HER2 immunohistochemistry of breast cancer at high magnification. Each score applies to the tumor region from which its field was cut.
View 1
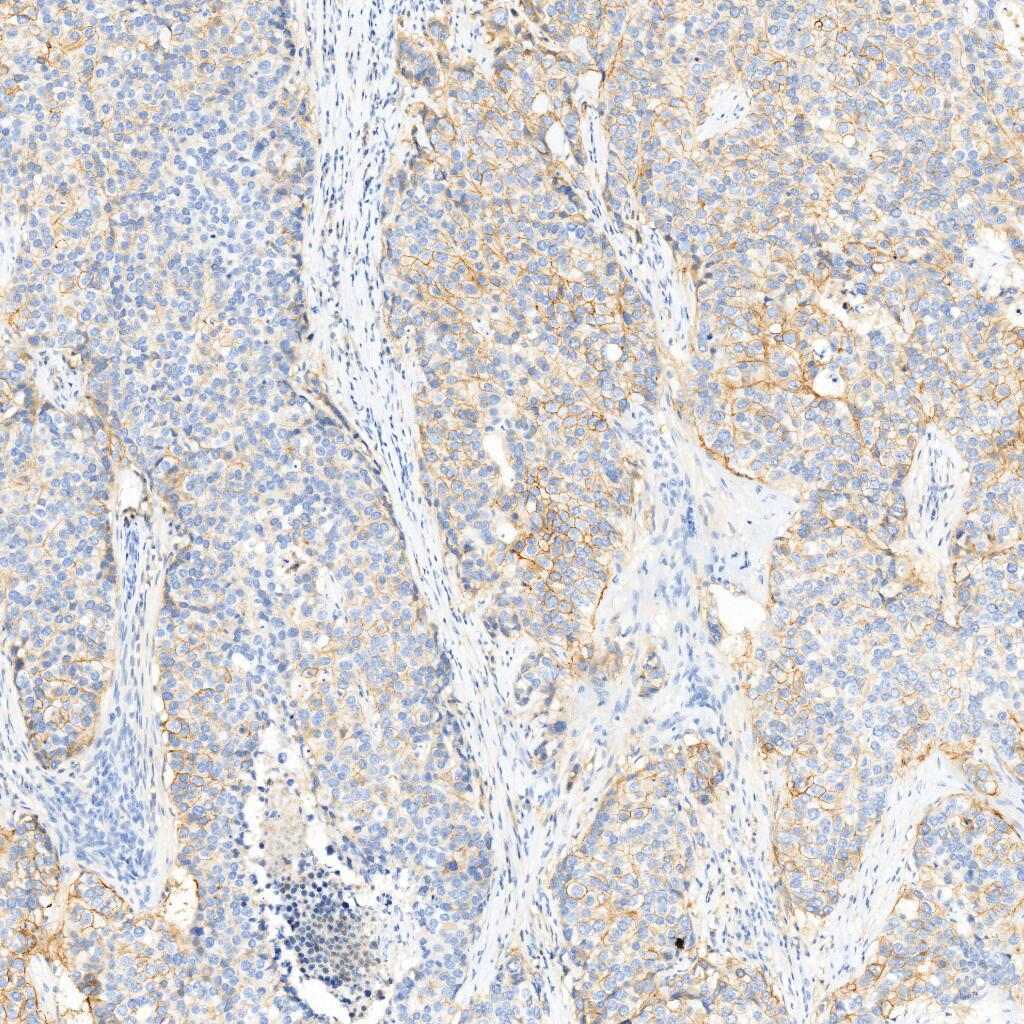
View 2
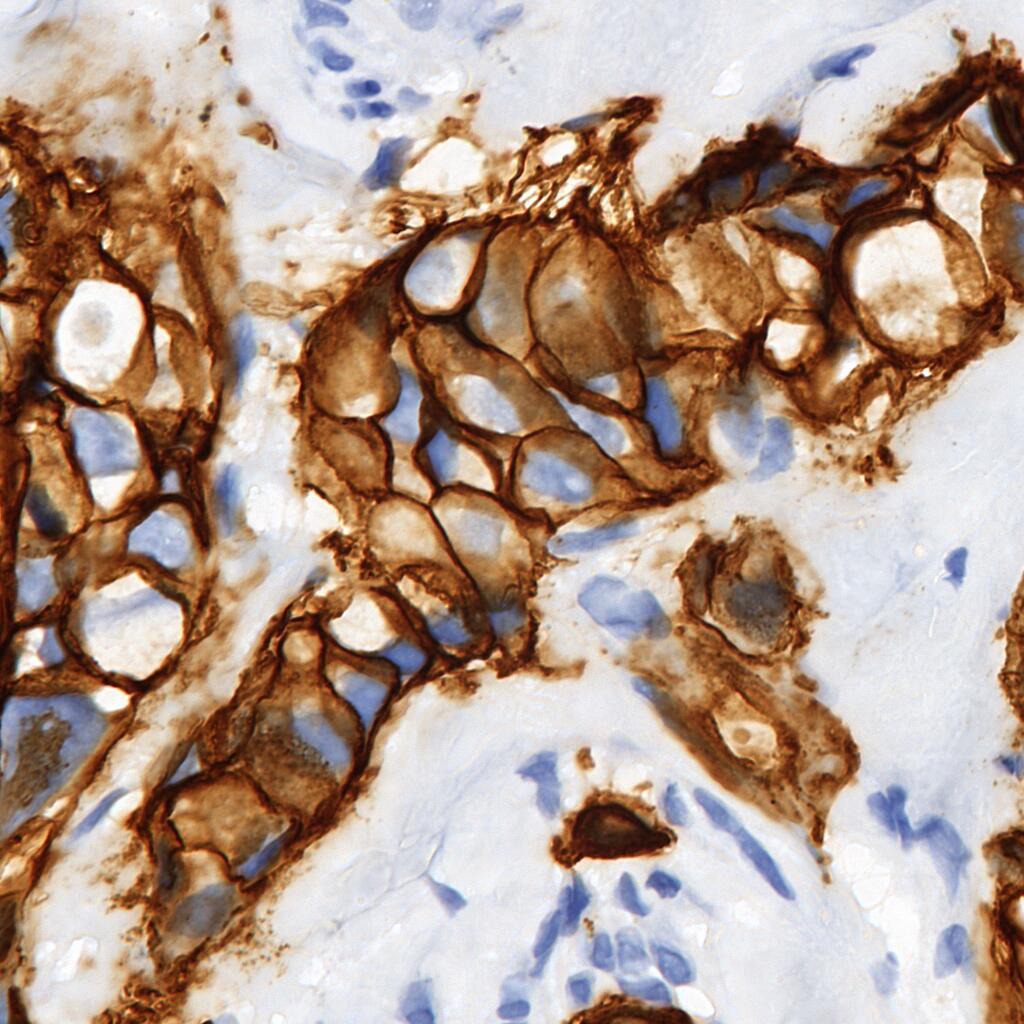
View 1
{"region_her2_score": "2+", "interpretation": "equivocal"}
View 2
{"region_her2_ihc_score": "3+", "interpretation": "positive"}